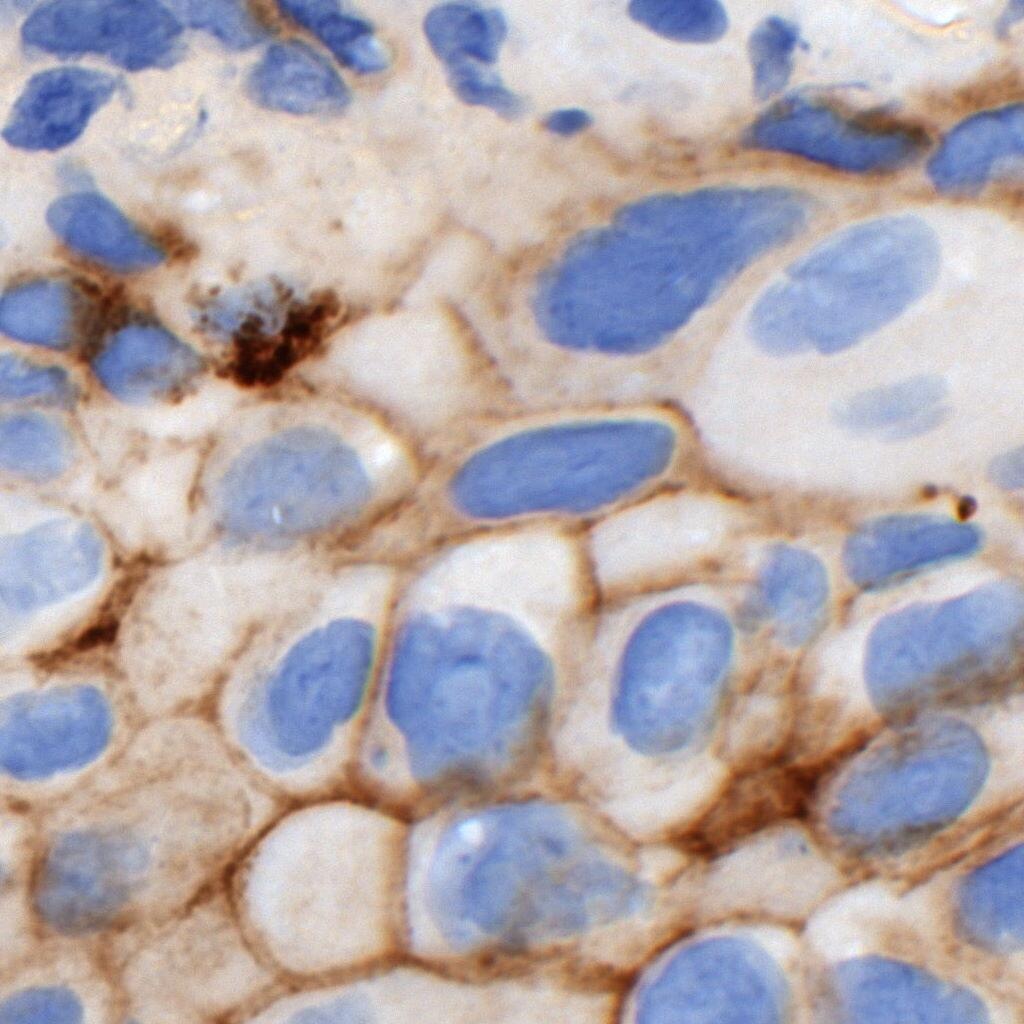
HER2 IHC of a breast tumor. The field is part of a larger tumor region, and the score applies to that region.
The region scores 2+, which is equivocal.